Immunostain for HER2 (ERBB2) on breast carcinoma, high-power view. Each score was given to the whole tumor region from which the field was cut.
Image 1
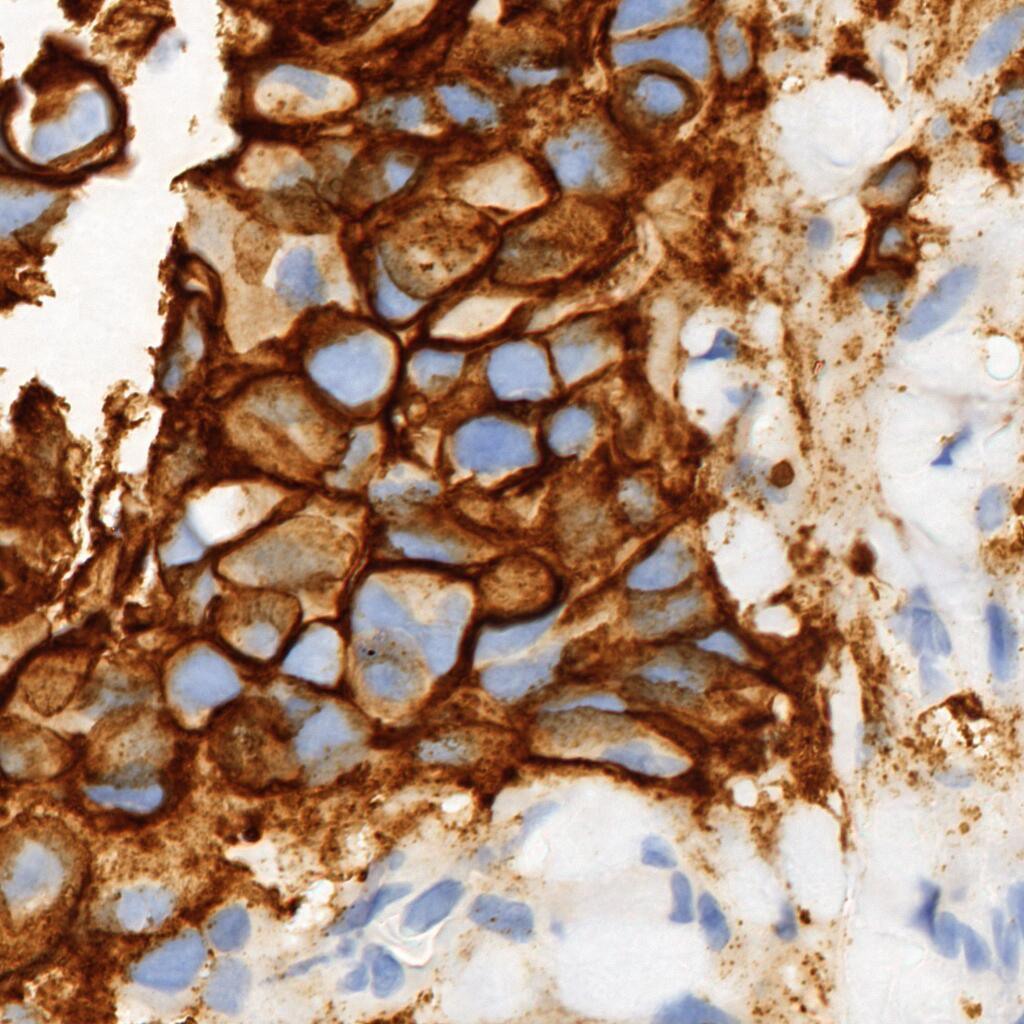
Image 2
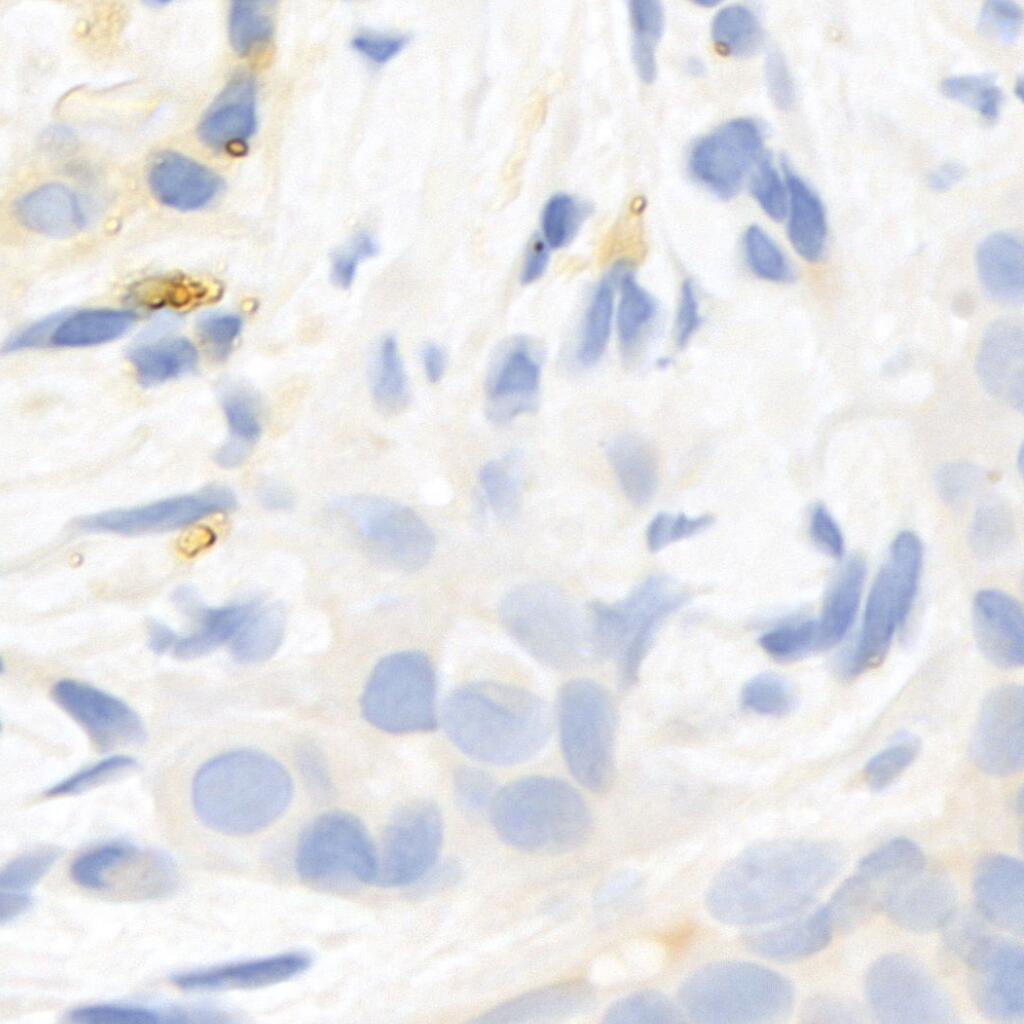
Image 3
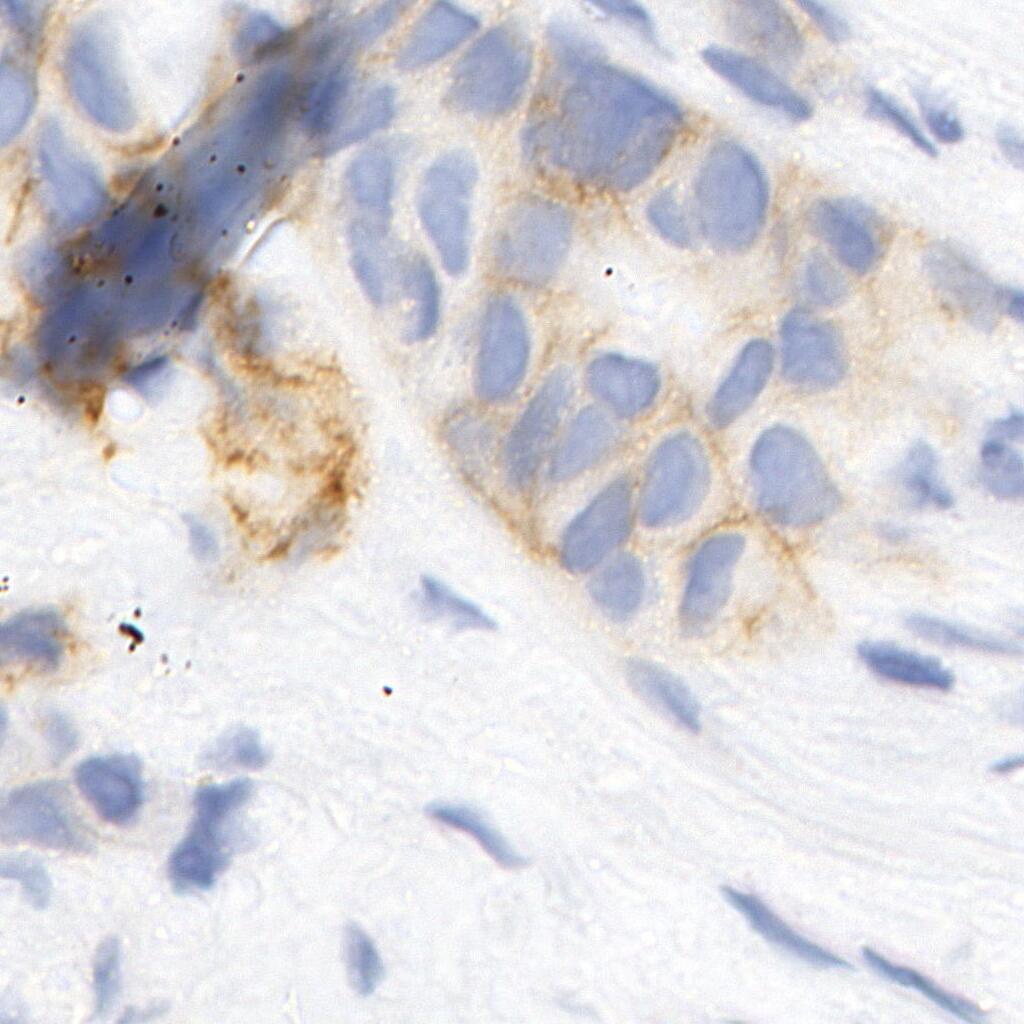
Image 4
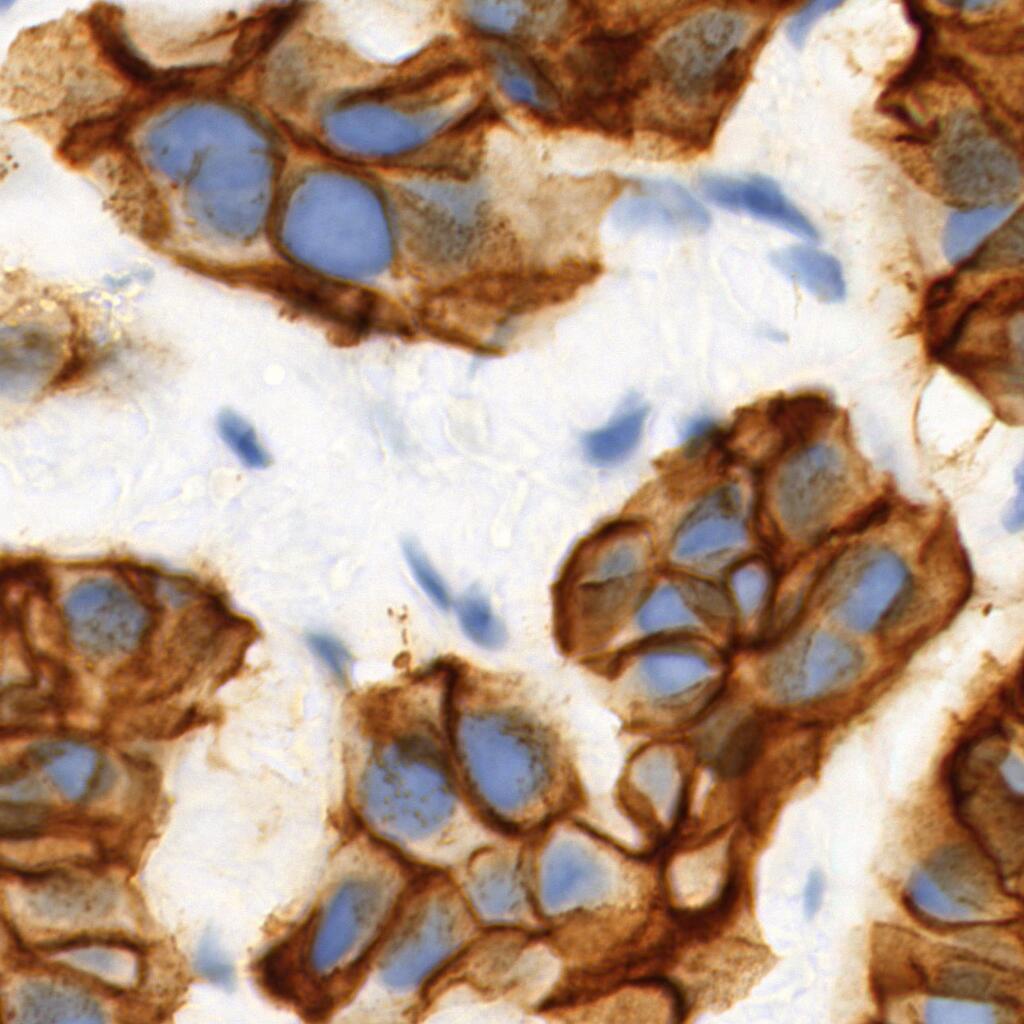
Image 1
IHC score of the tumor region: 3+
Interpretation: positive
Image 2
Region's HER2 IHC score: 0
Interpretation: negative
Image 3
IHC score of the tumor region: 1+
Interpretation: negative
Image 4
HER2 score of the region: 3+
Interpretation: positive